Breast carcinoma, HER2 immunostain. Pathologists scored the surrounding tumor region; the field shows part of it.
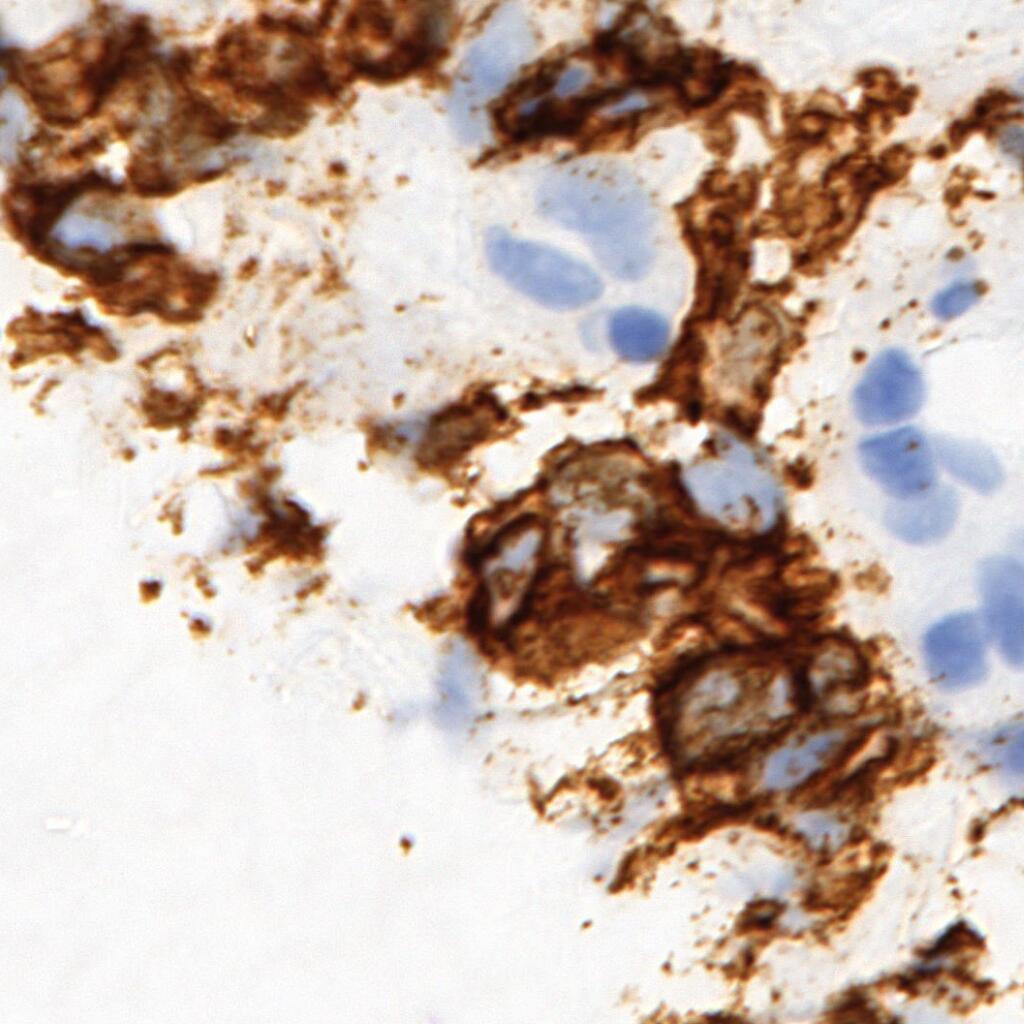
The region scores 3+, which is positive.